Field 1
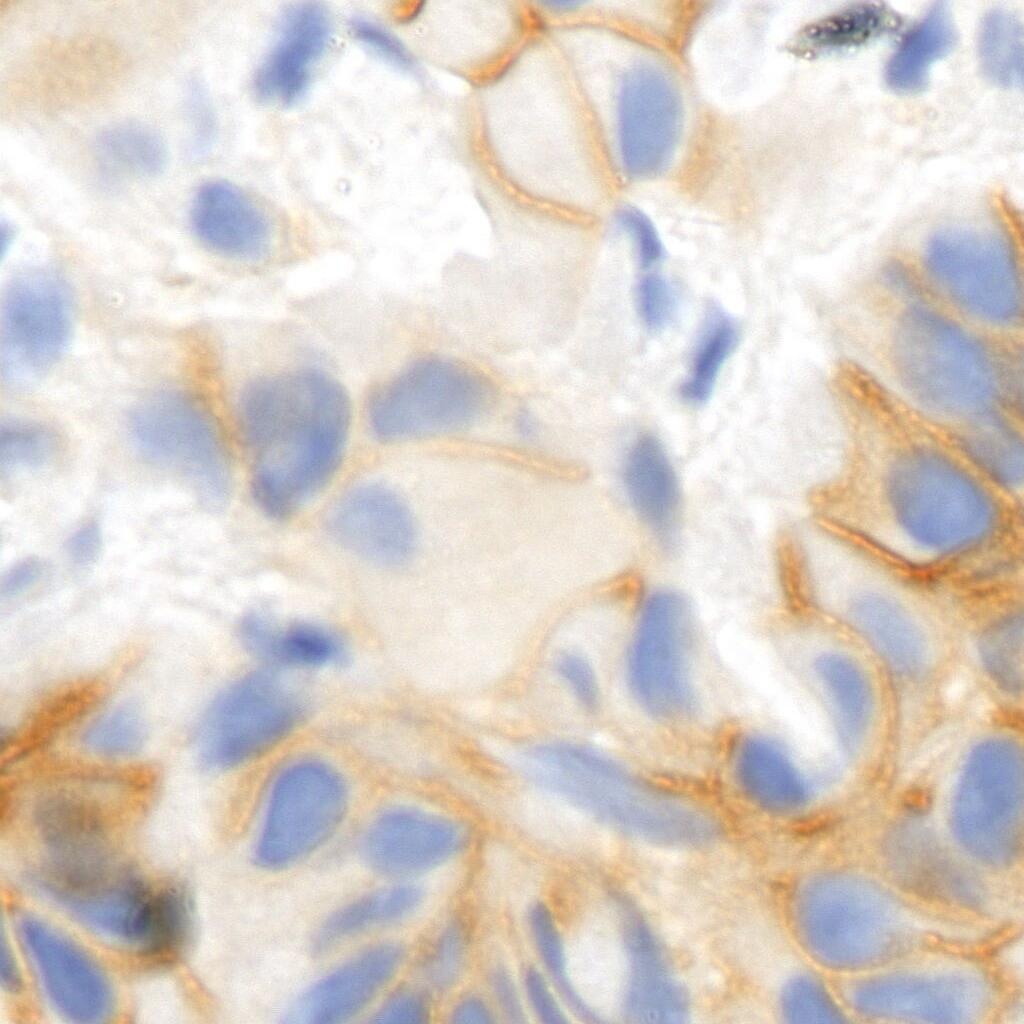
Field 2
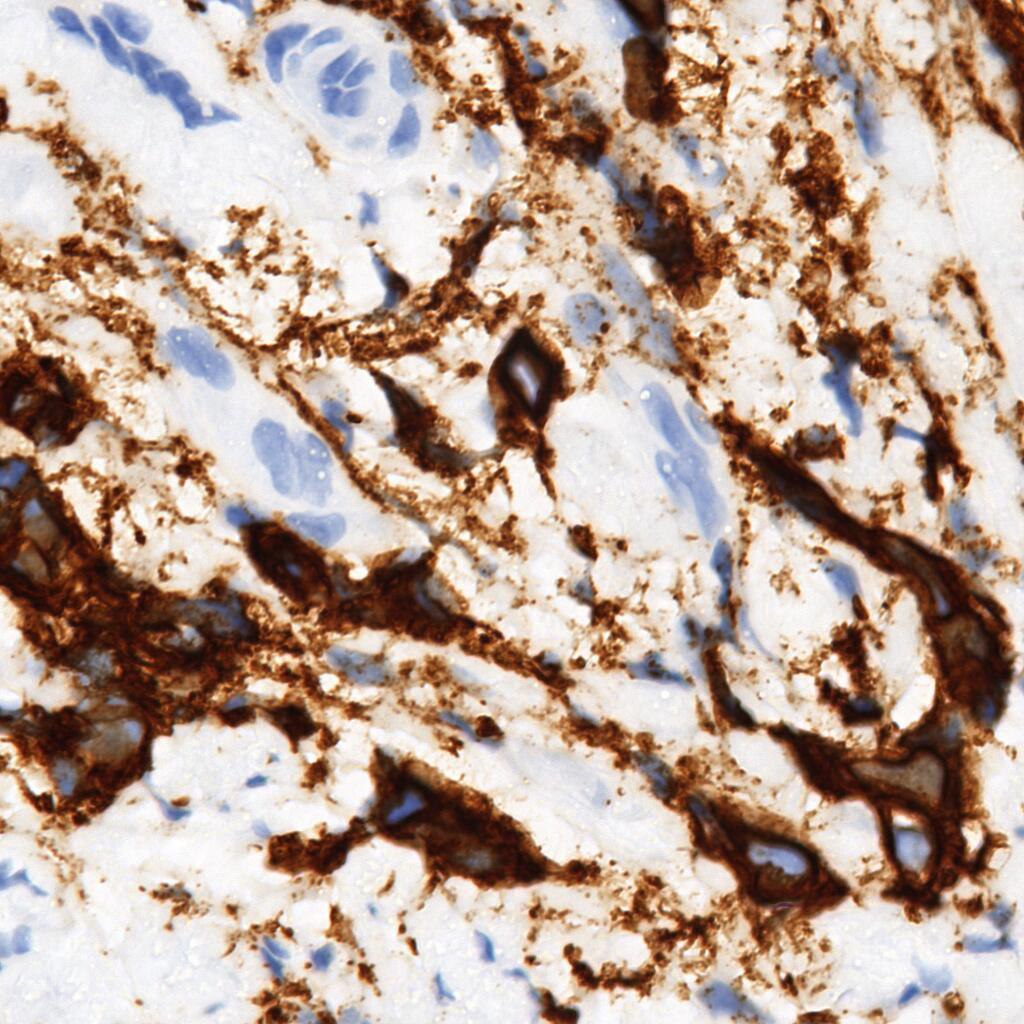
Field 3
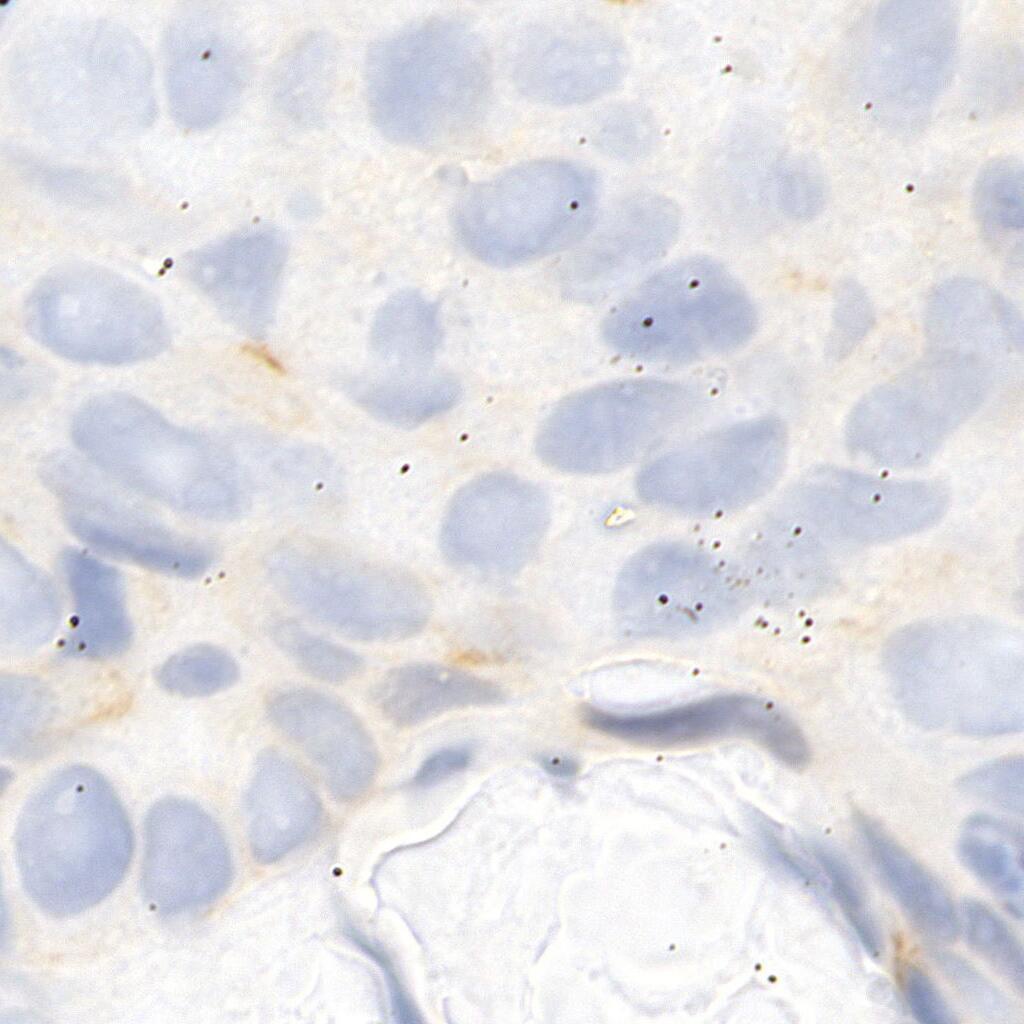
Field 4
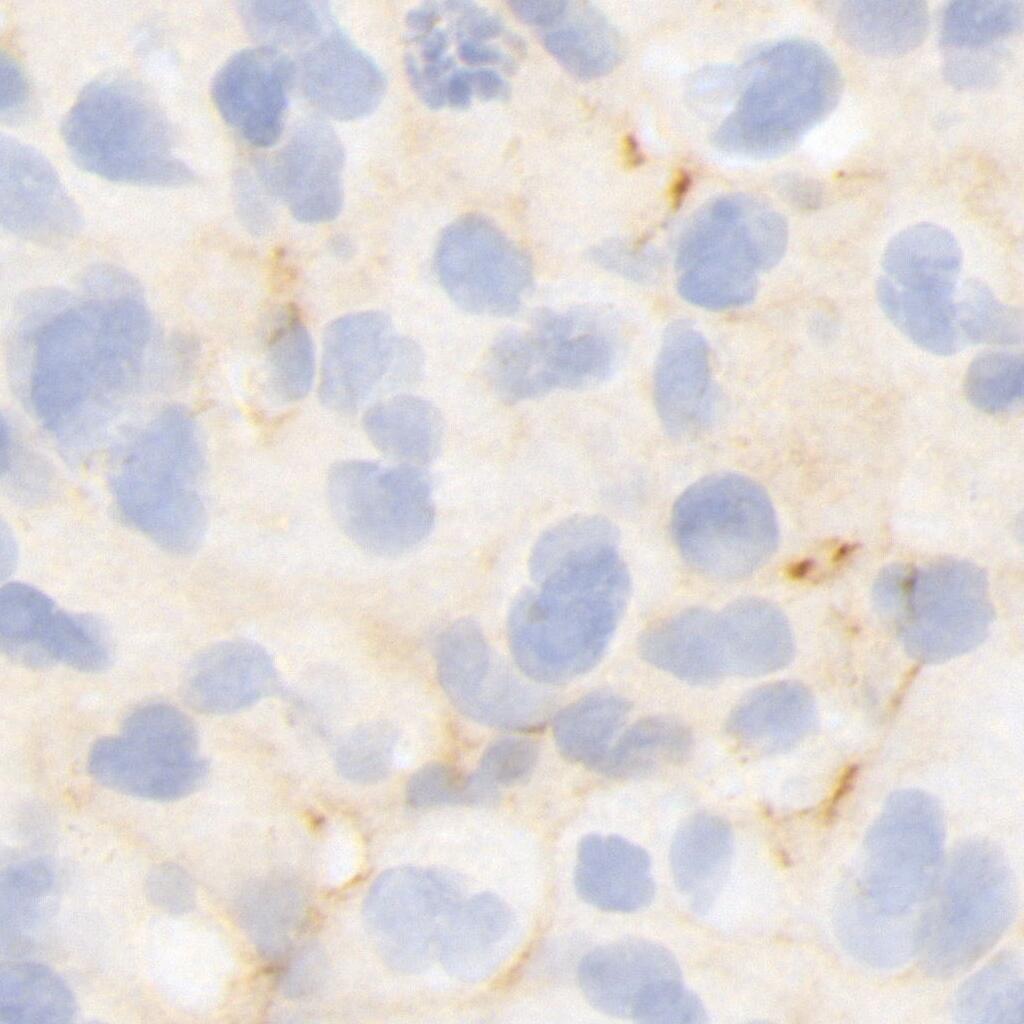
HER2 IHC of a breast tumor.
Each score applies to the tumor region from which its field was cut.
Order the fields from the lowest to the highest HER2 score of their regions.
Field 3 (0), Field 4 (1+), Field 1 (2+), Field 2 (3+).
Field 1: equivocal.
Field 2: positive.
Field 3: negative.
Field 4: negative.